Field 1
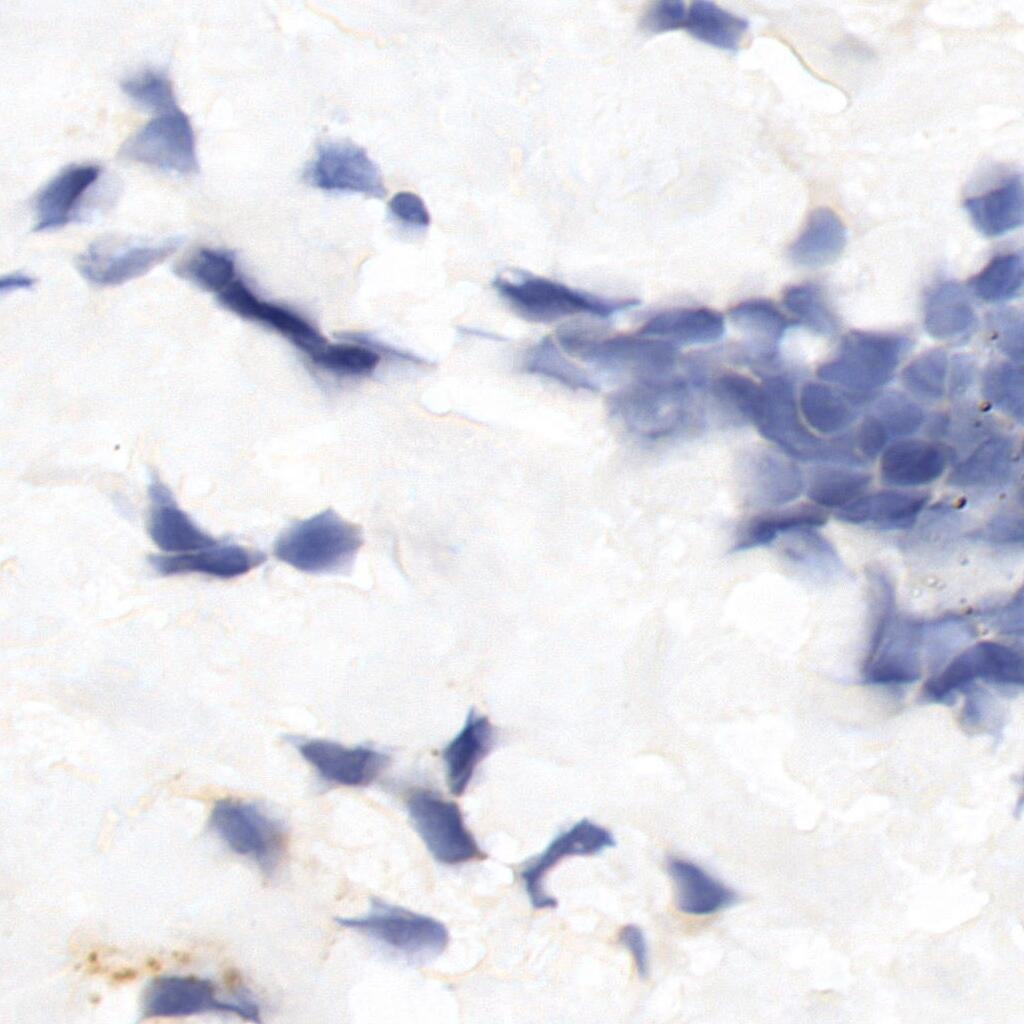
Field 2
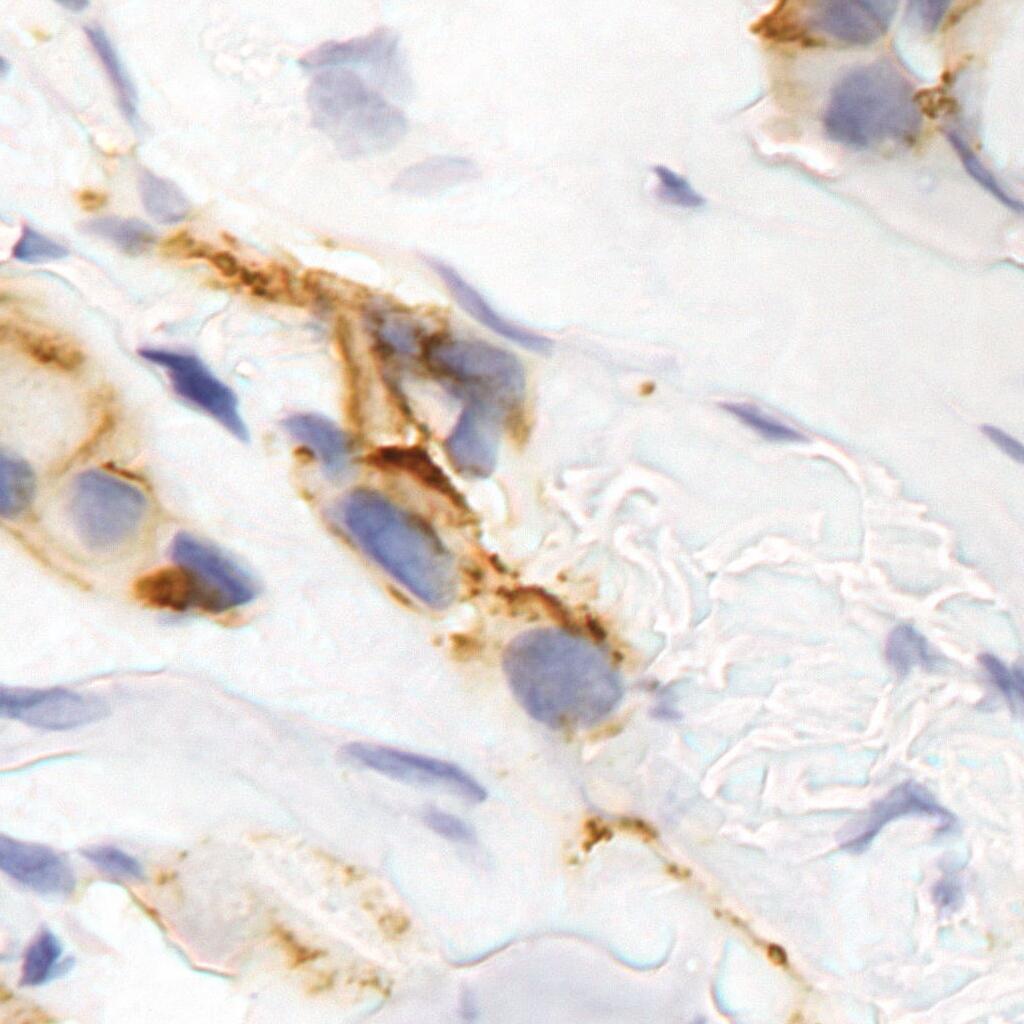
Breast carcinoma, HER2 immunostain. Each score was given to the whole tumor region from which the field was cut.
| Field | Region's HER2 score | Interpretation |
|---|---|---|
| 1 | 0 | negative |
| 2 | 1+ | negative |